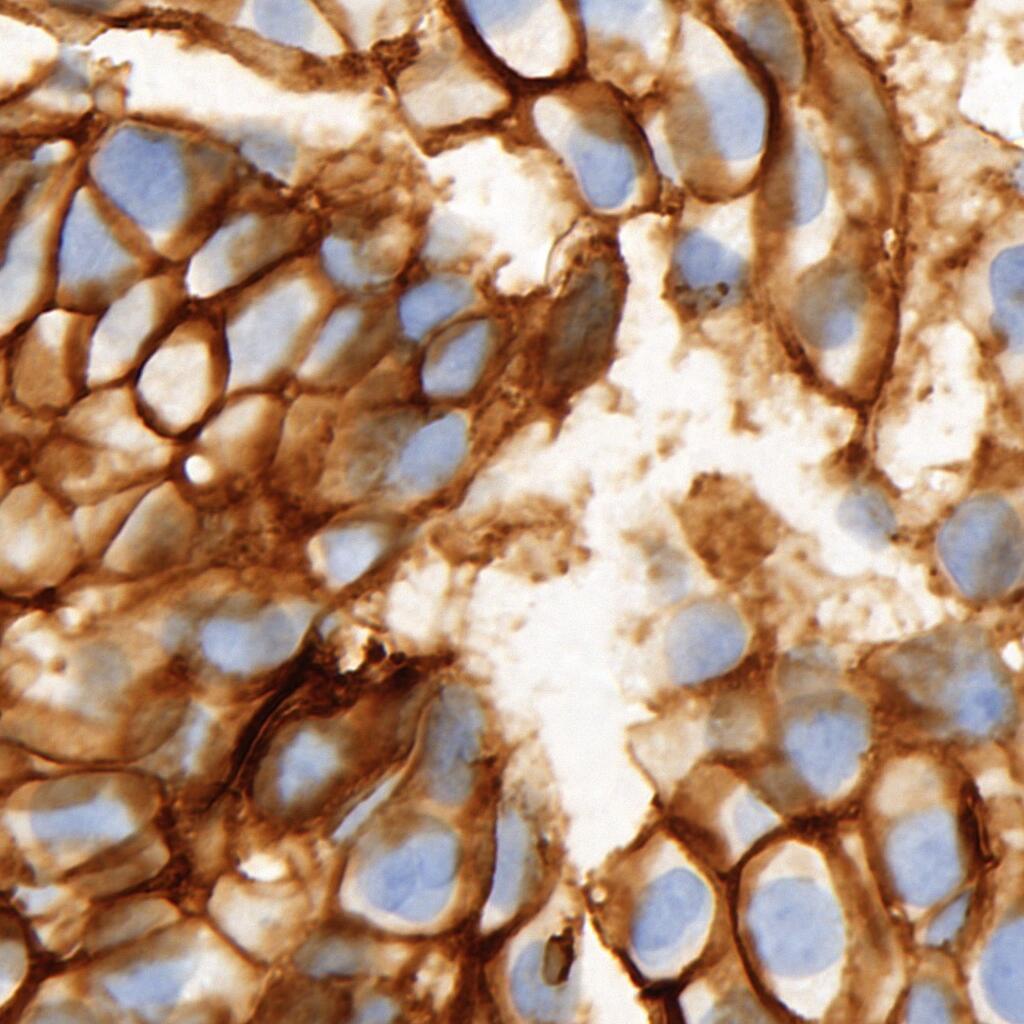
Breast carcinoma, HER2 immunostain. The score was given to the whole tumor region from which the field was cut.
The region scores 3+, which is positive.